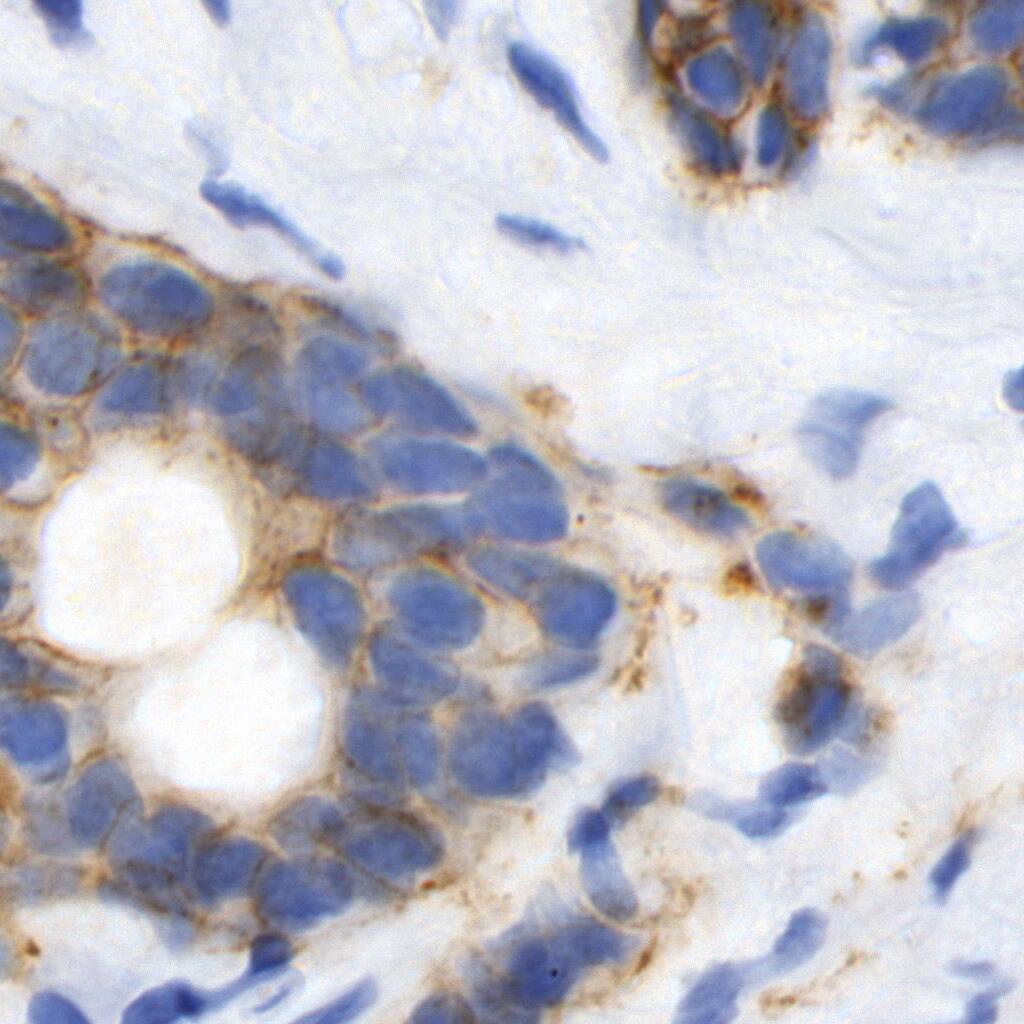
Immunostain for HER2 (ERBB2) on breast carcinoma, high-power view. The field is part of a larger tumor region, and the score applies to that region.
IHC score of the tumor region: 1+, negative.